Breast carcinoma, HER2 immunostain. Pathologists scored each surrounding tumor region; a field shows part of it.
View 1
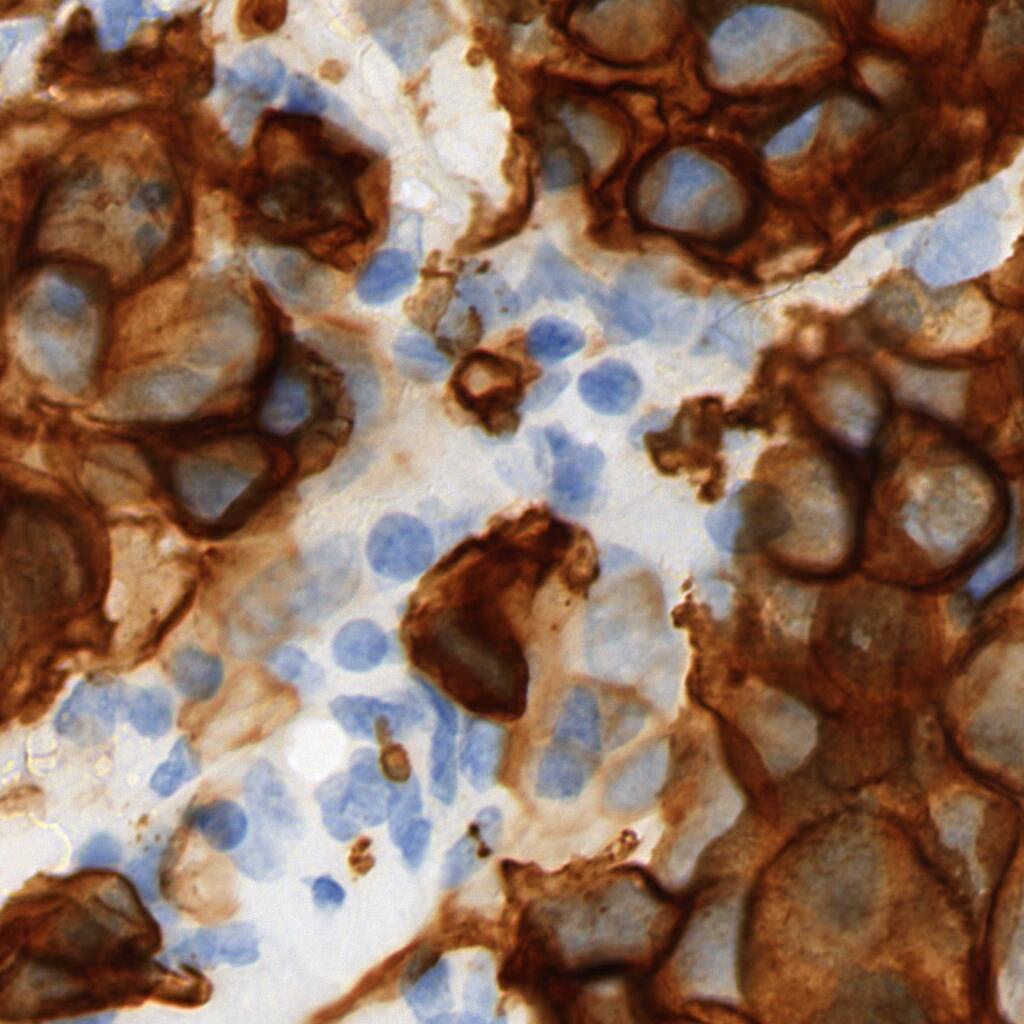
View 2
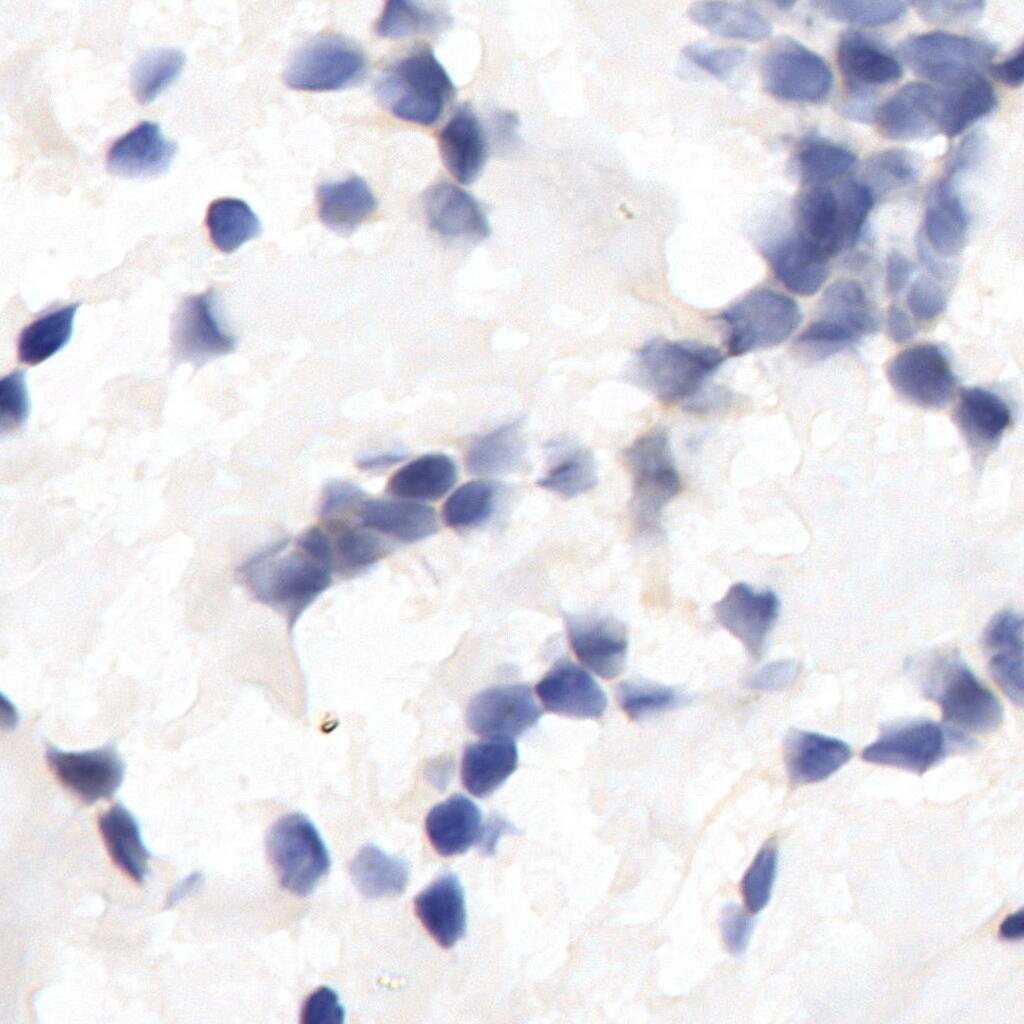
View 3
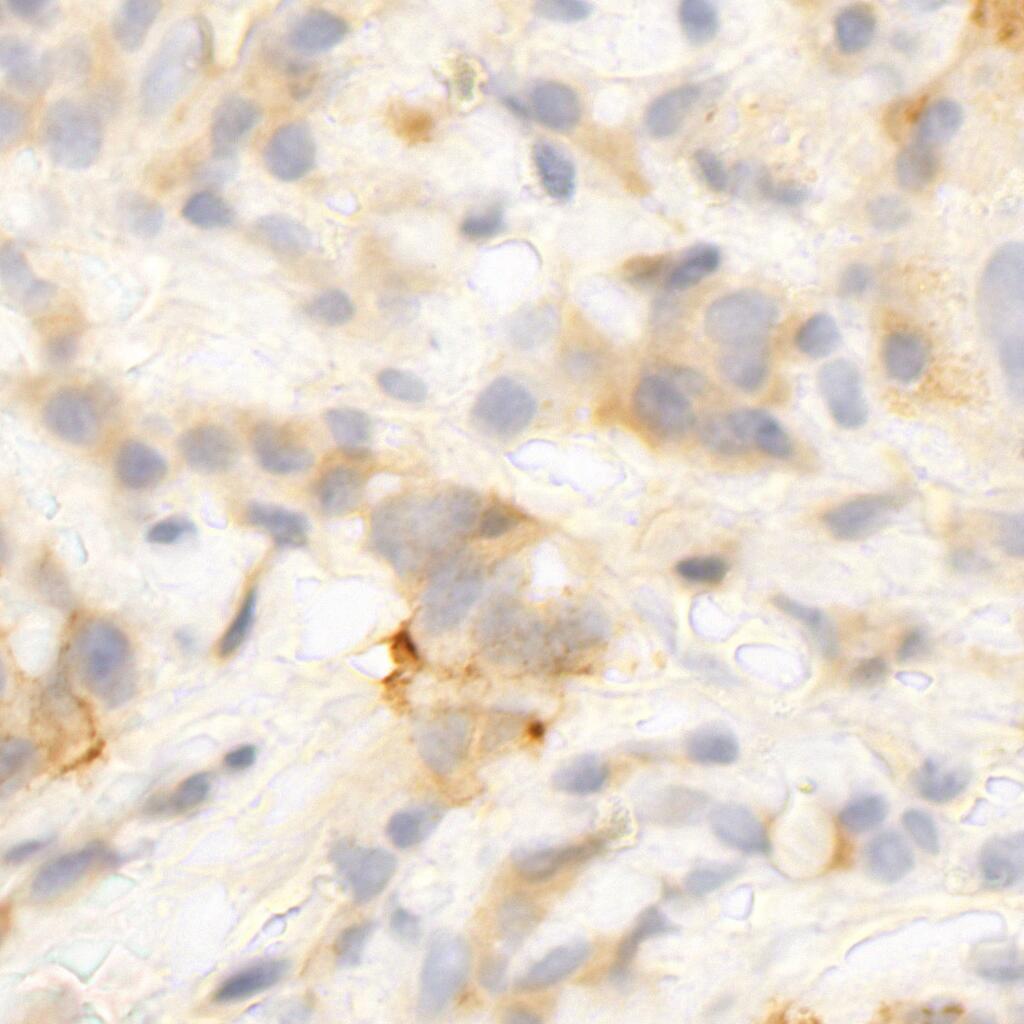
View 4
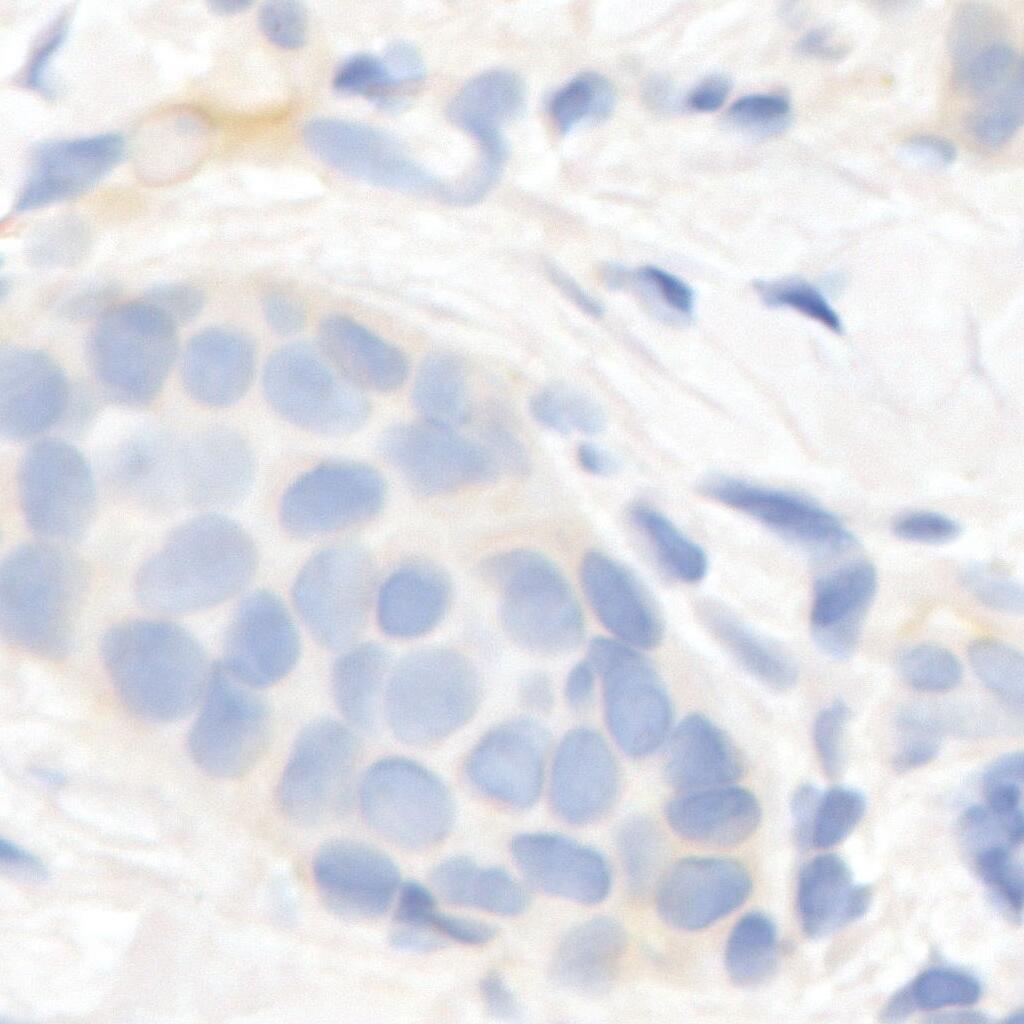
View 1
Region's HER2 IHC score: 3+, positive. This score means intense, complete circumferential membrane staining in over 10% of tumor cells.
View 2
Region's HER2 IHC score: 0 (negative).
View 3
Region's HER2 IHC score: 1+, negative. This score means faint or weak, incomplete membrane staining.
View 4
Region's HER2 IHC score: 0 (negative).